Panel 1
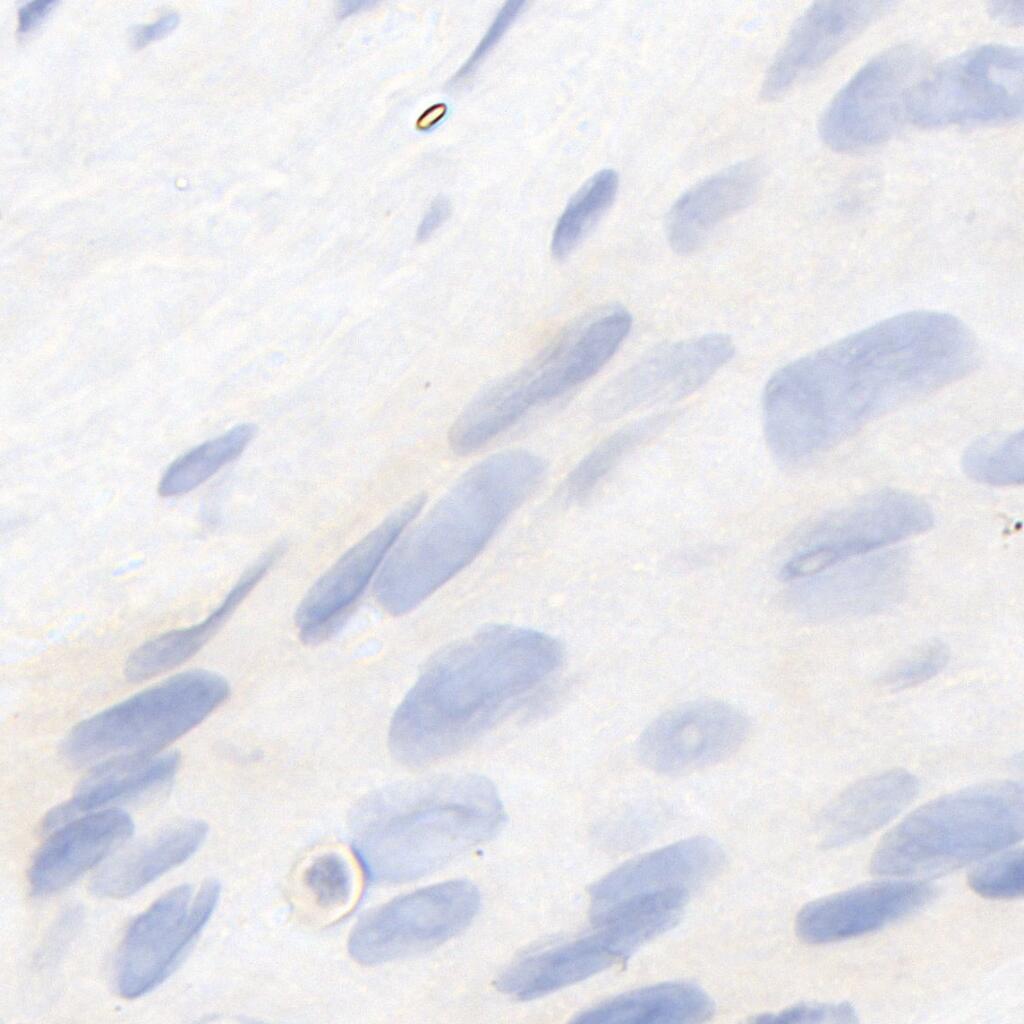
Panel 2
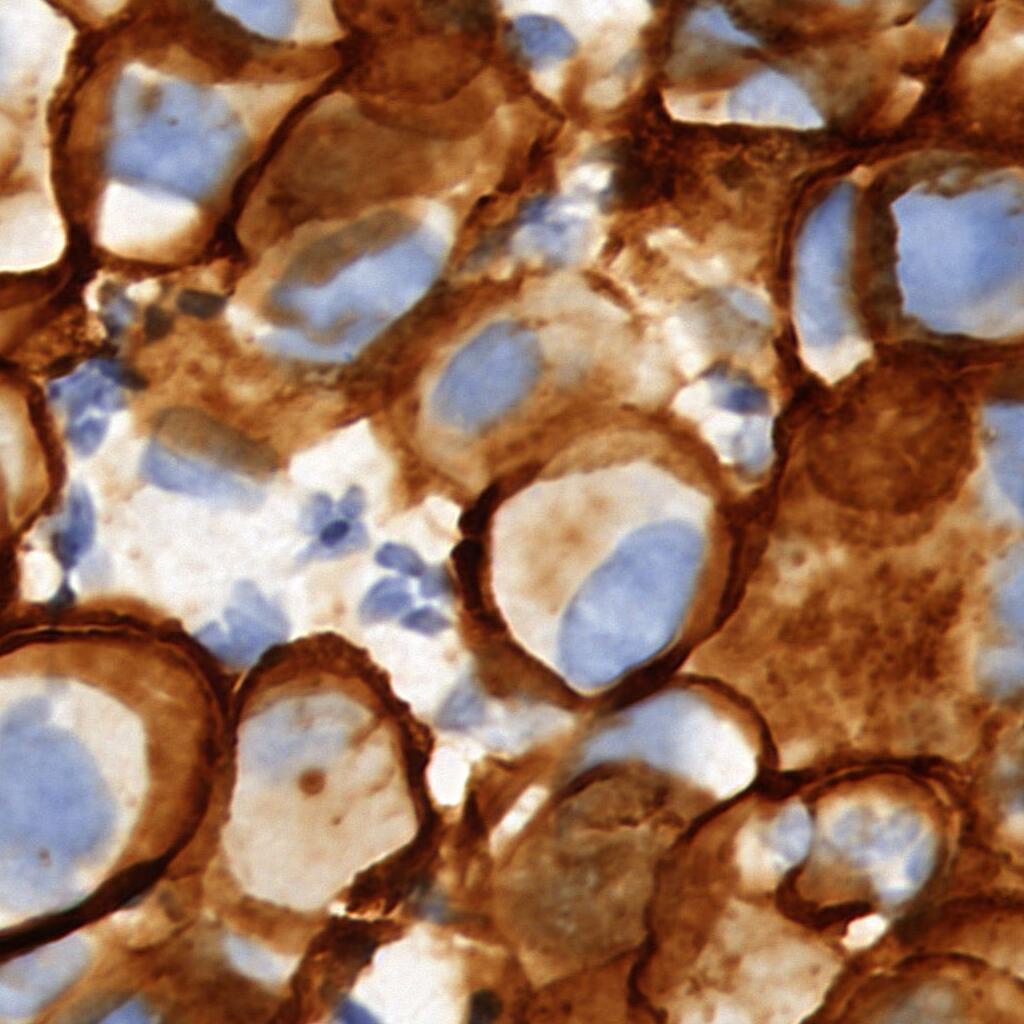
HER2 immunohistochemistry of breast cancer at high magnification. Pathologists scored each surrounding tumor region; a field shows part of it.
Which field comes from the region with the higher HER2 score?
The region of Panel 2 (3+) scores higher than the region of Panel 1 (0).
Panel 1: negative.
Panel 2: positive.